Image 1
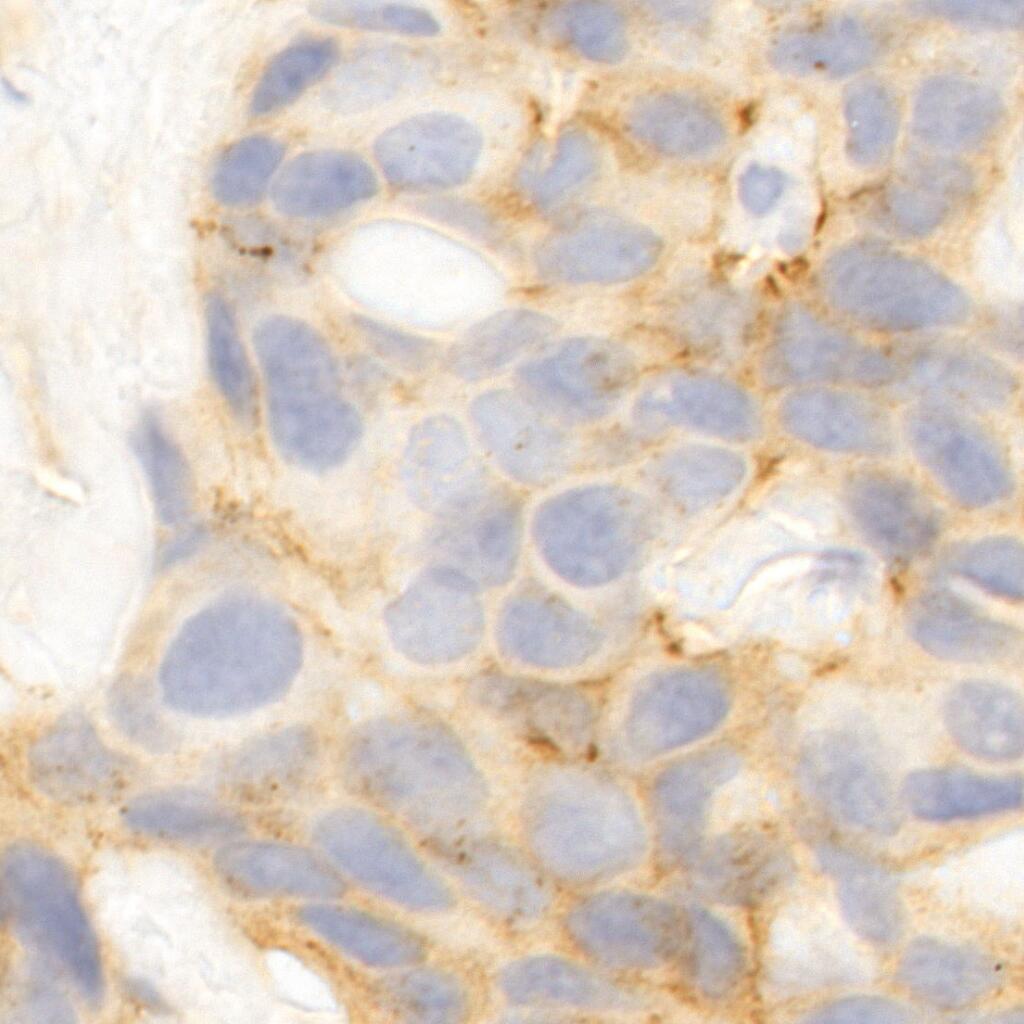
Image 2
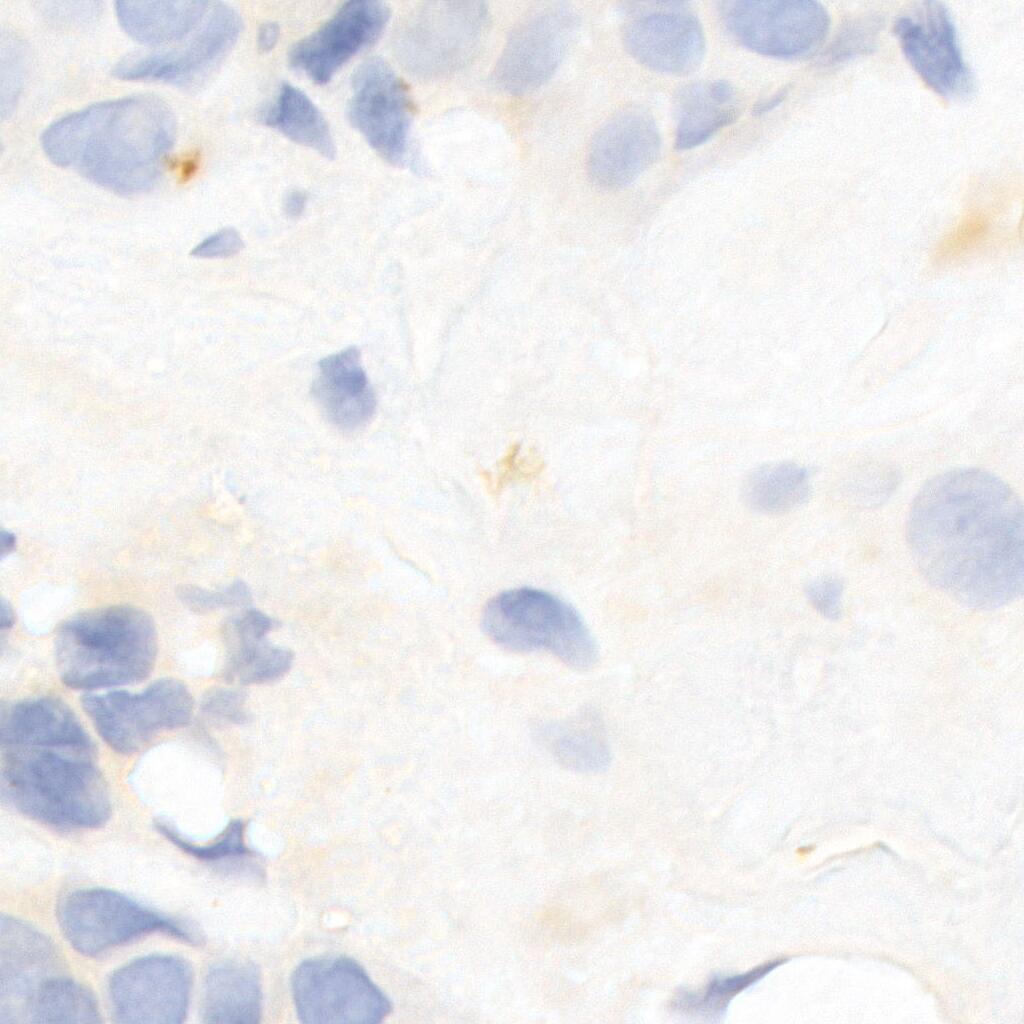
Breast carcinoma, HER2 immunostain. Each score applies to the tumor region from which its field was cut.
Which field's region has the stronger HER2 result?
The region of Image 1 (1+) scores higher than the region of Image 2 (0).
Image 1: negative.
Image 2: negative.